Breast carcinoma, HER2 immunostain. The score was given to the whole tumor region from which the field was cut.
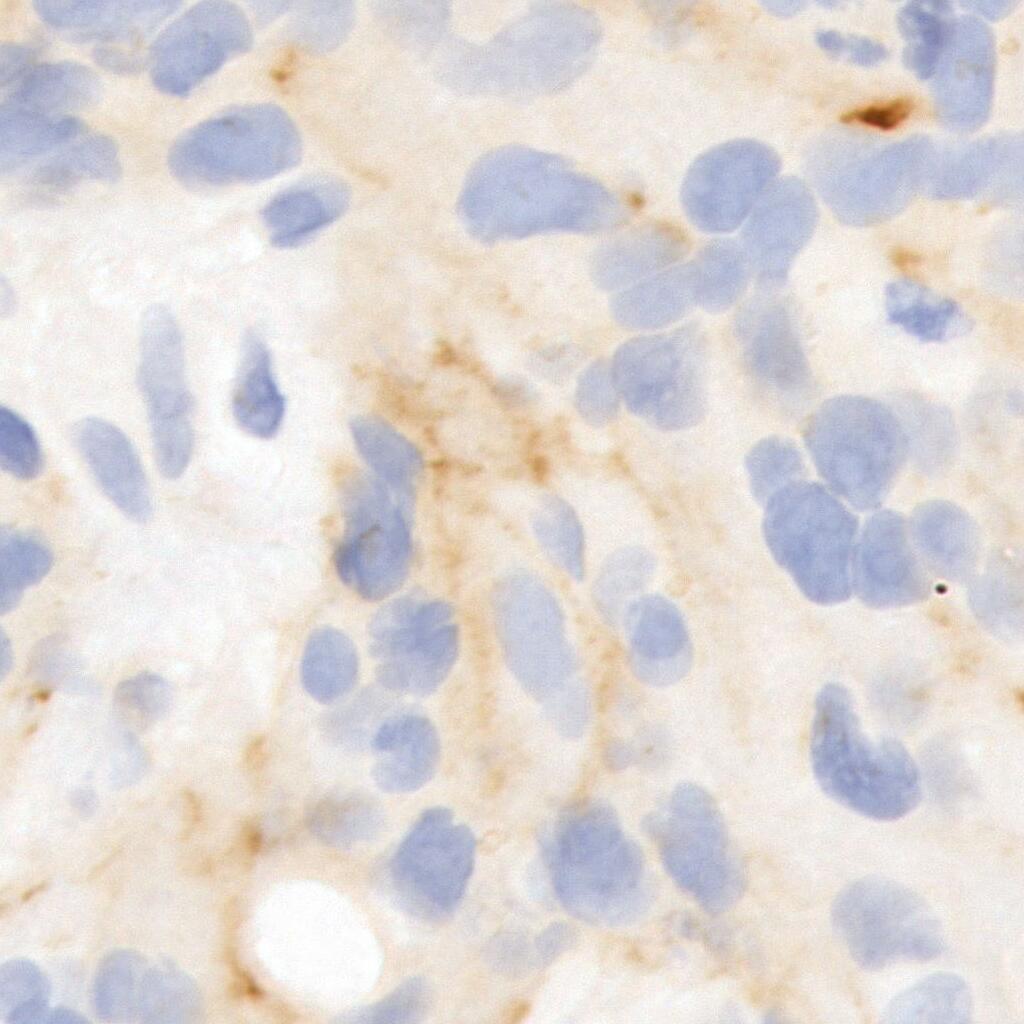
{"region_her2_score": "1+", "interpretation": "negative"}